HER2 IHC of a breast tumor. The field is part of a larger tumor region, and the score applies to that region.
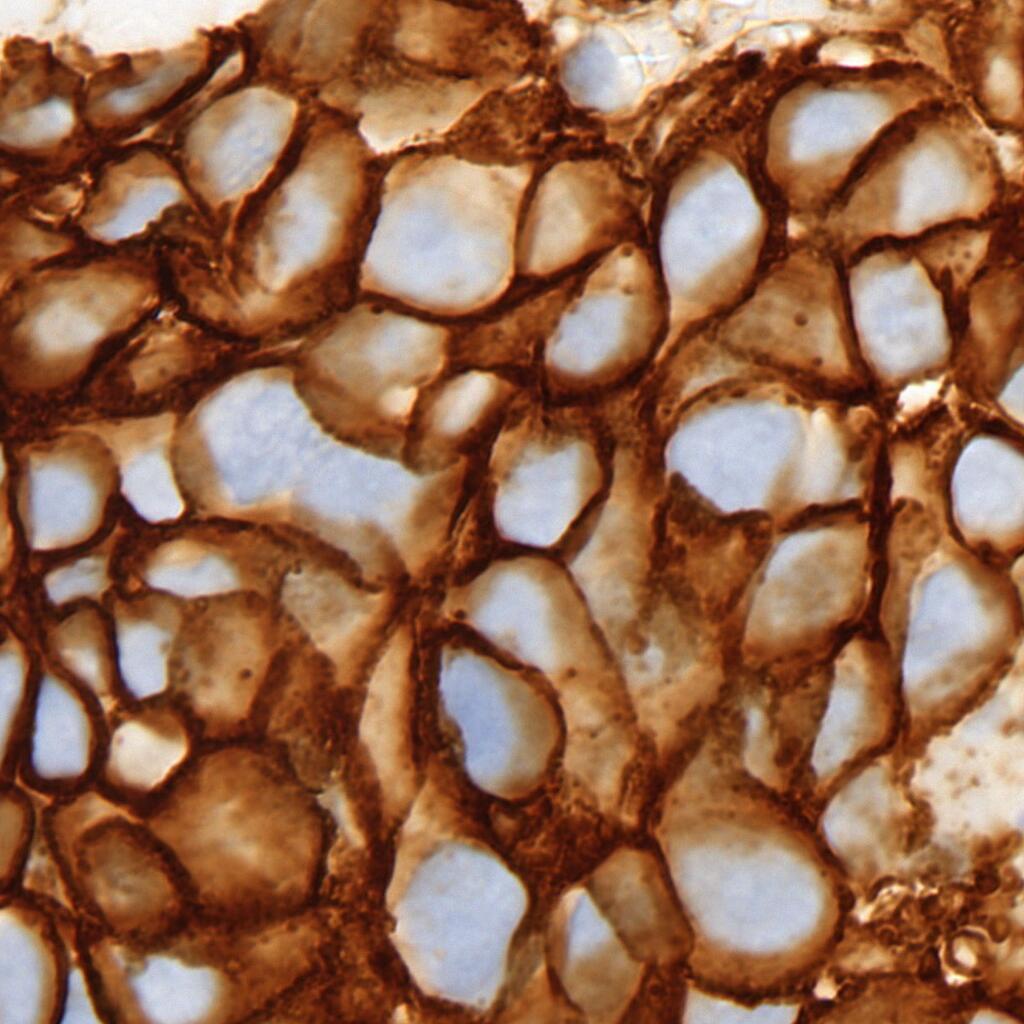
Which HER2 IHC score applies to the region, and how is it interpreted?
Region's HER2 IHC score: 3+, positive.